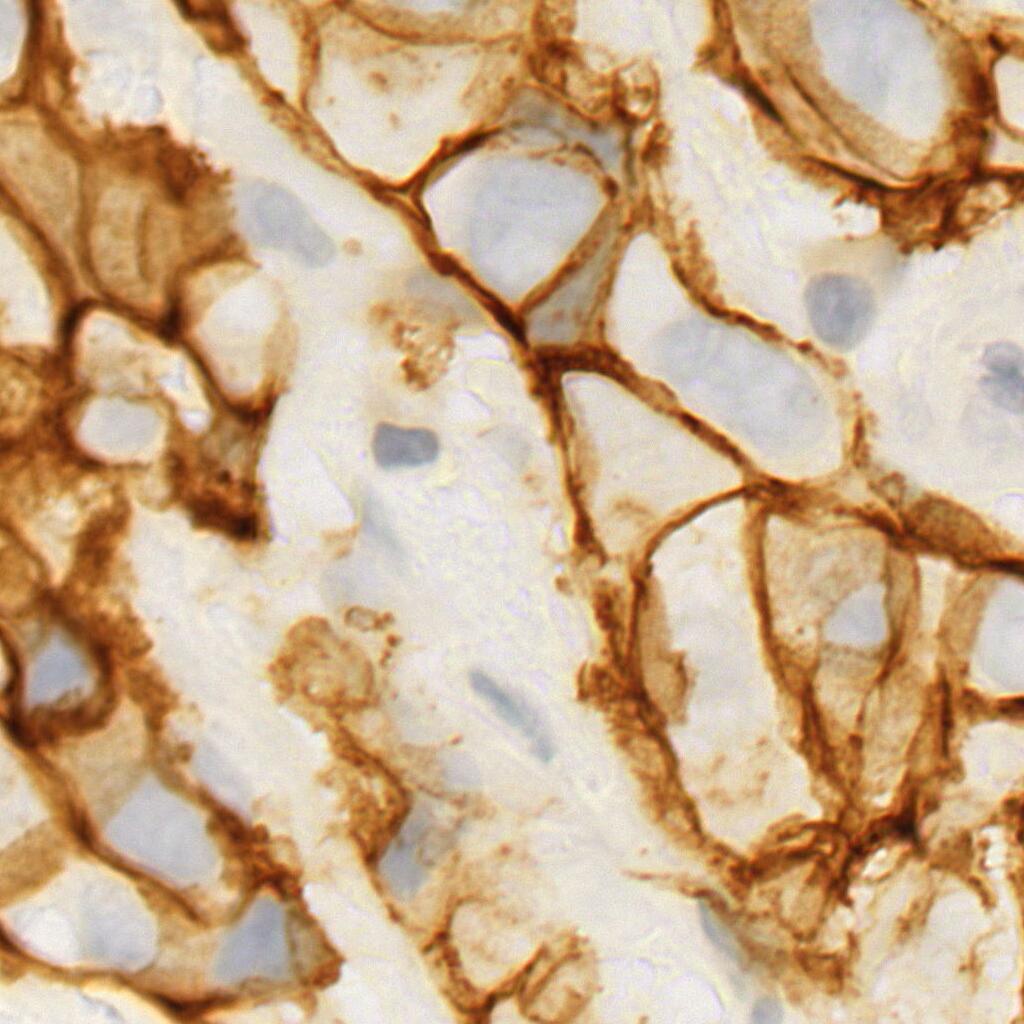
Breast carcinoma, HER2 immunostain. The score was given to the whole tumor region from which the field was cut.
Region's HER2 IHC score: 3+ (positive).